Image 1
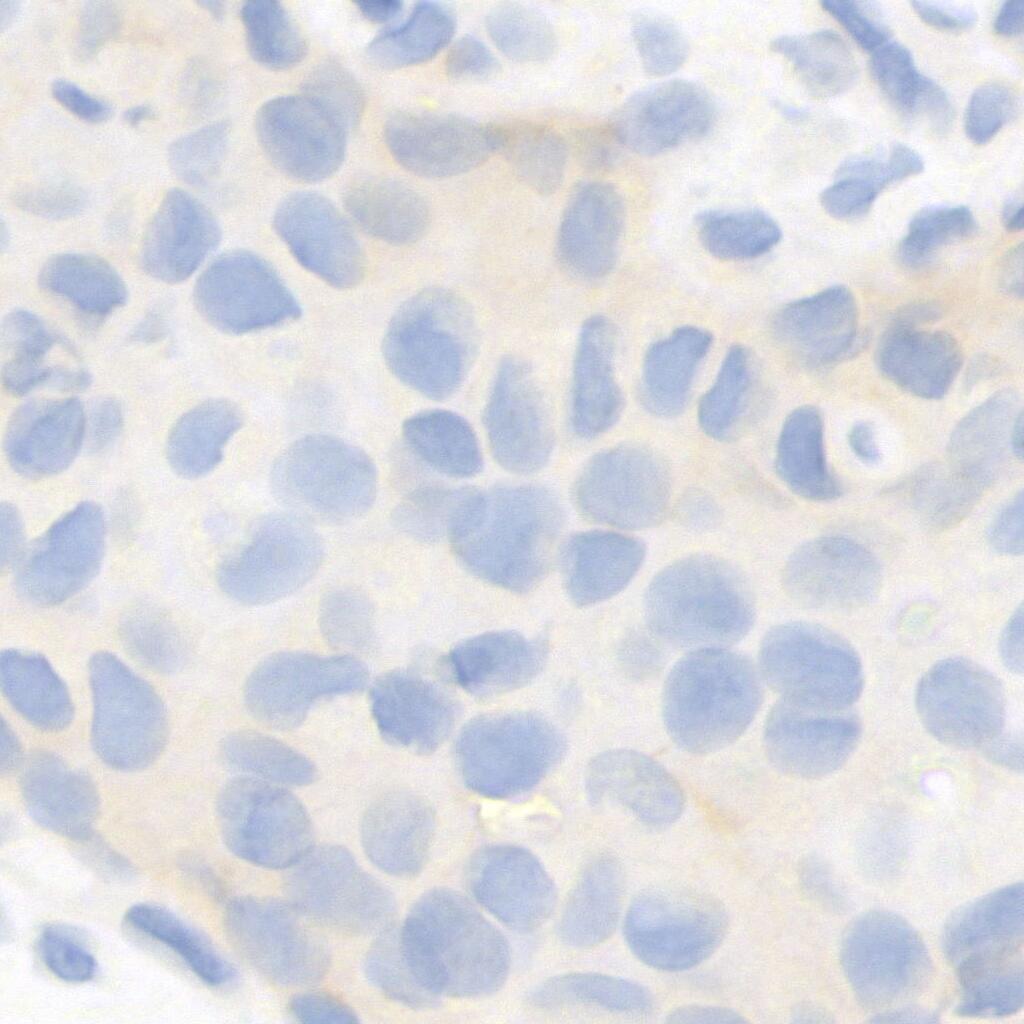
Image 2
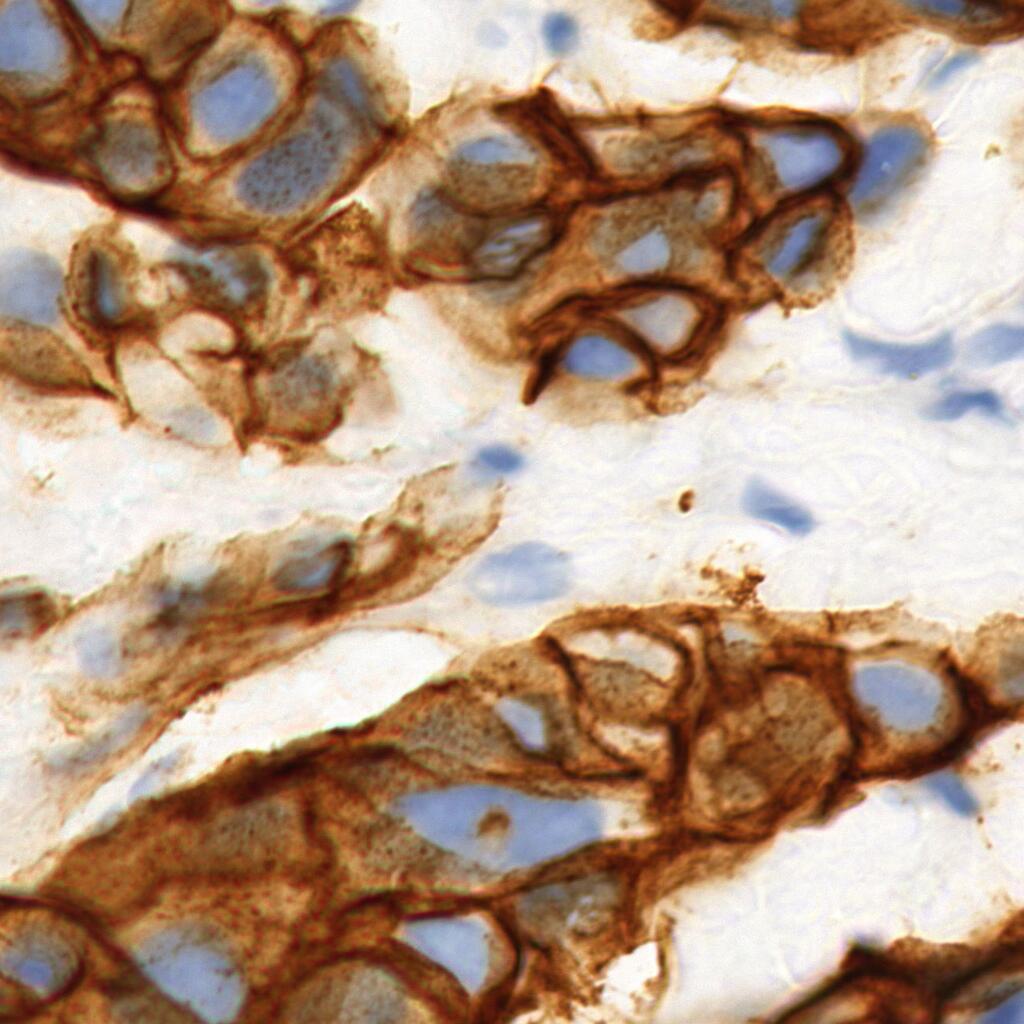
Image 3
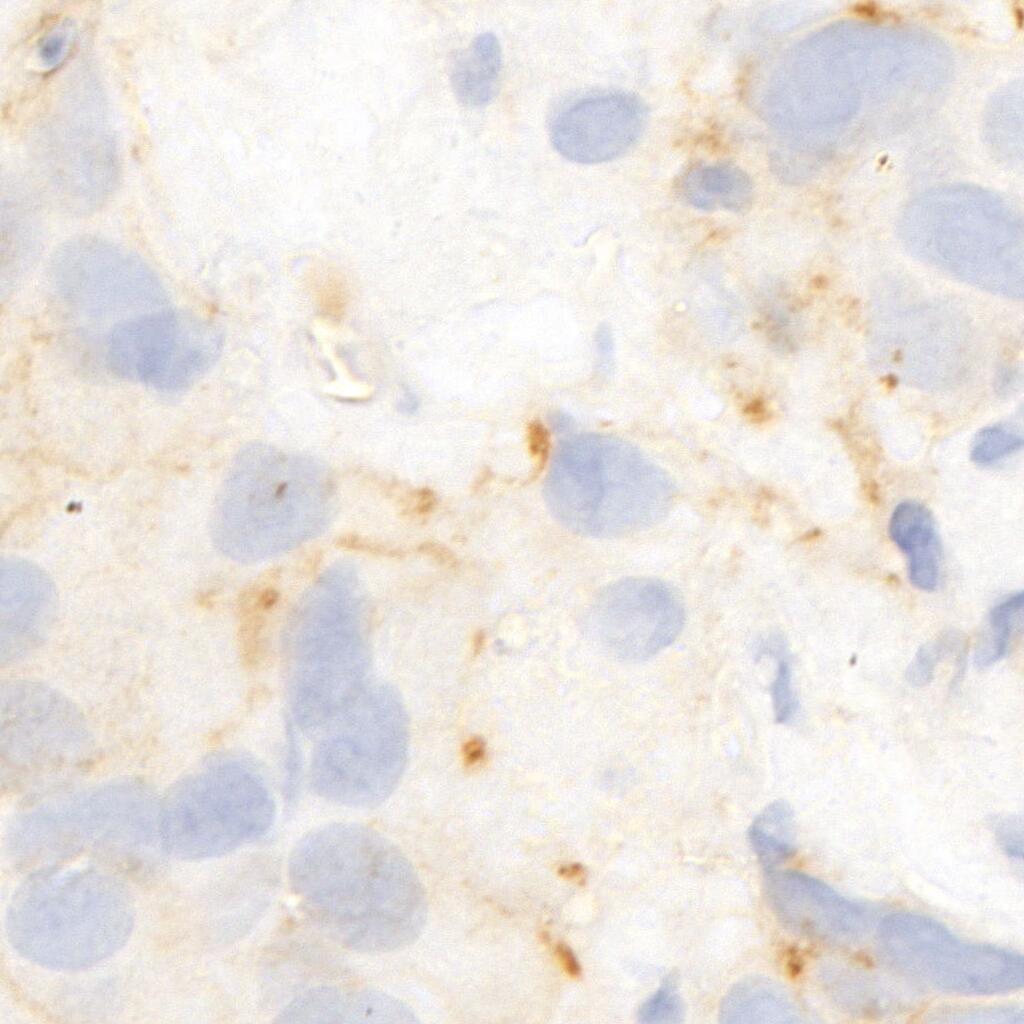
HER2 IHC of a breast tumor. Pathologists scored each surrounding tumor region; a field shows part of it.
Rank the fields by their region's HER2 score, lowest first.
Image 1 (0), Image 3 (1+), Image 2 (3+).
Image 1: negative.
Image 2: positive.
Image 3: negative.